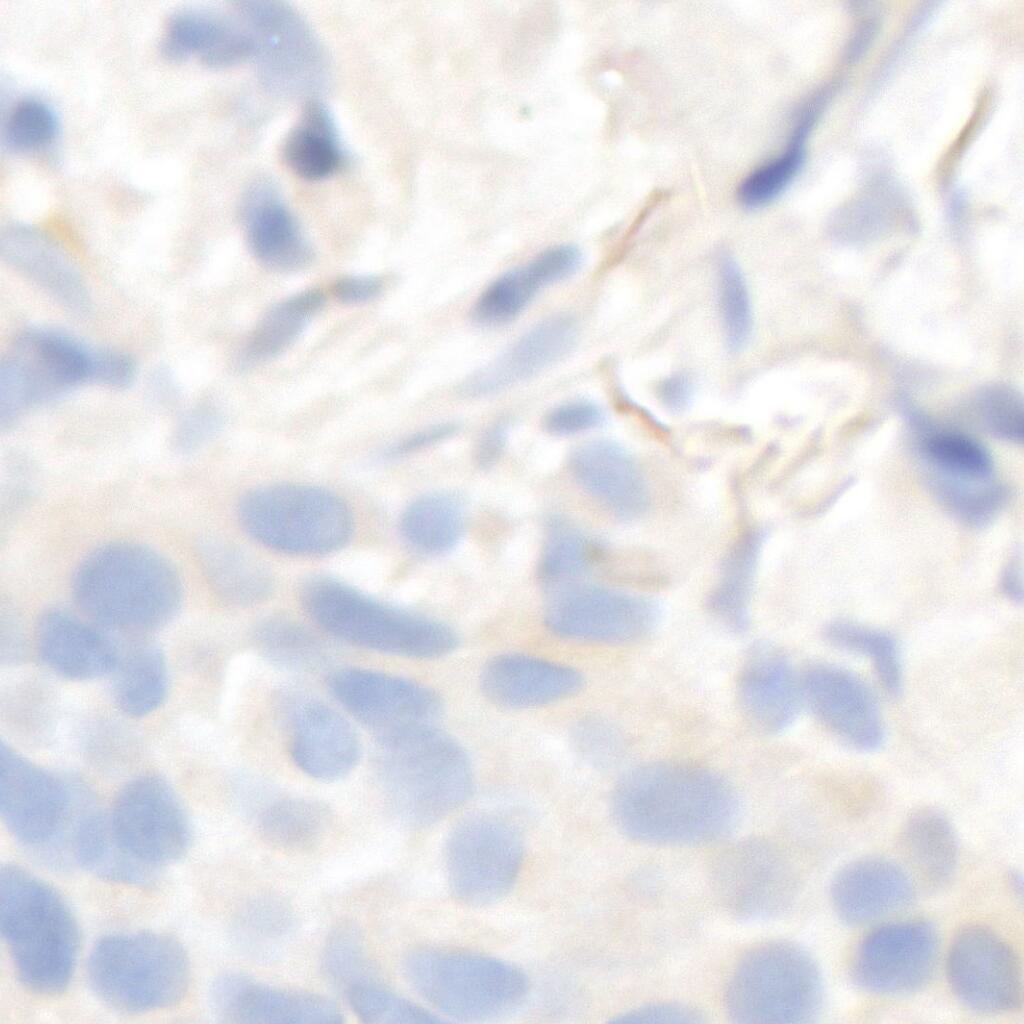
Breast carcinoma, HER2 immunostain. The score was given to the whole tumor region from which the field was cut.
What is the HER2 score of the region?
The region is negative for HER2 by immunohistochemistry (score 0). A patient's HER2 score is read over the whole tumor, not one field.